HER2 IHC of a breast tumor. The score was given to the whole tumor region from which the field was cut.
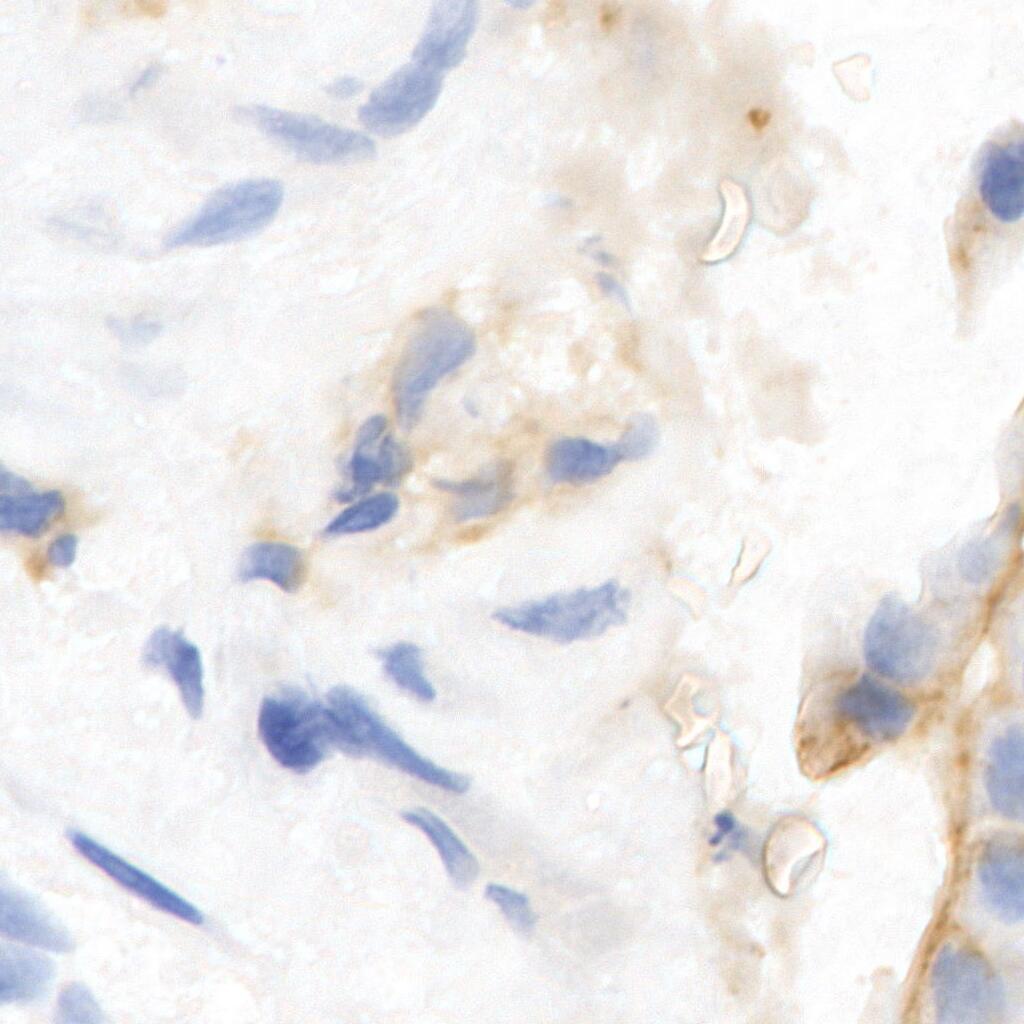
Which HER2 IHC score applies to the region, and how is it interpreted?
The region is negative for HER2 by immunohistochemistry (score 1+). A patient's HER2 score is read over the whole tumor, not one field.